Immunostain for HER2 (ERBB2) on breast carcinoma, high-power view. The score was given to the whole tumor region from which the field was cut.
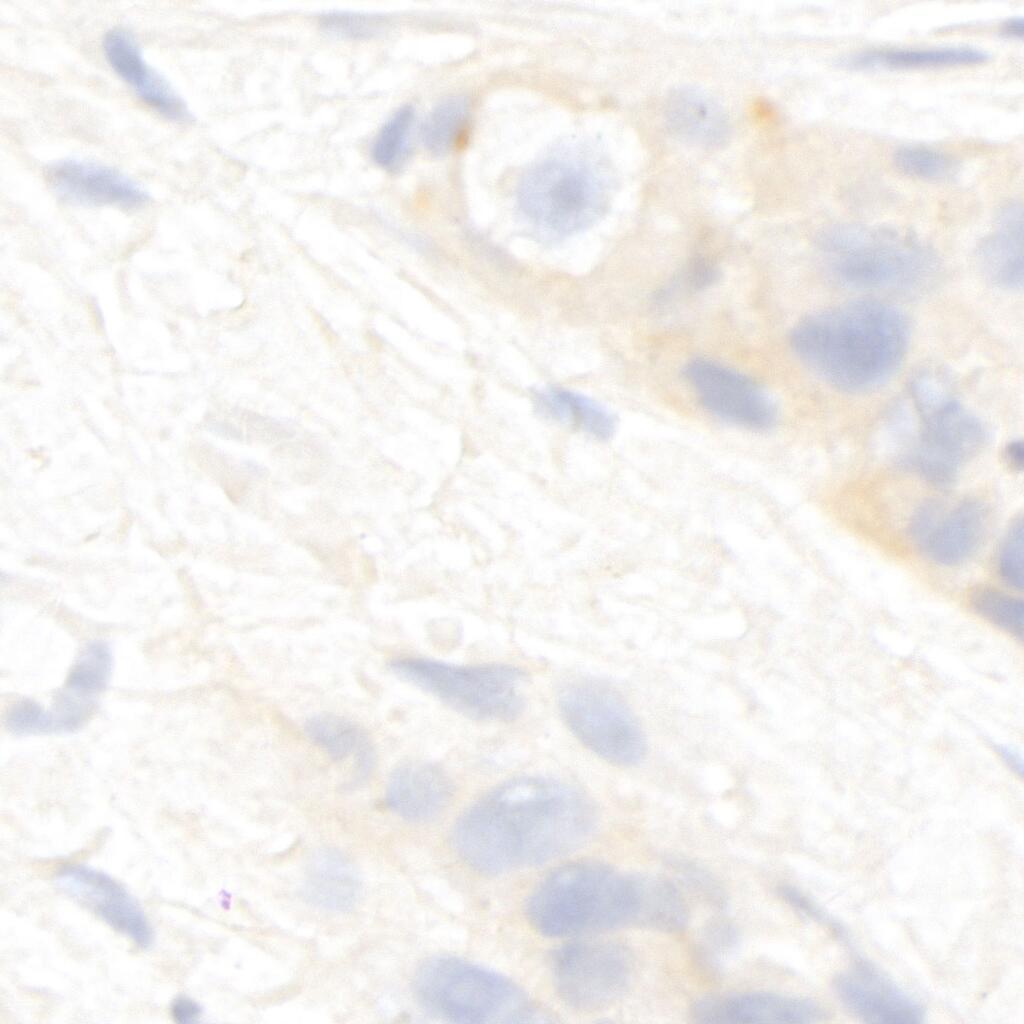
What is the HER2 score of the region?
HER2 score of the region: 0, negative.